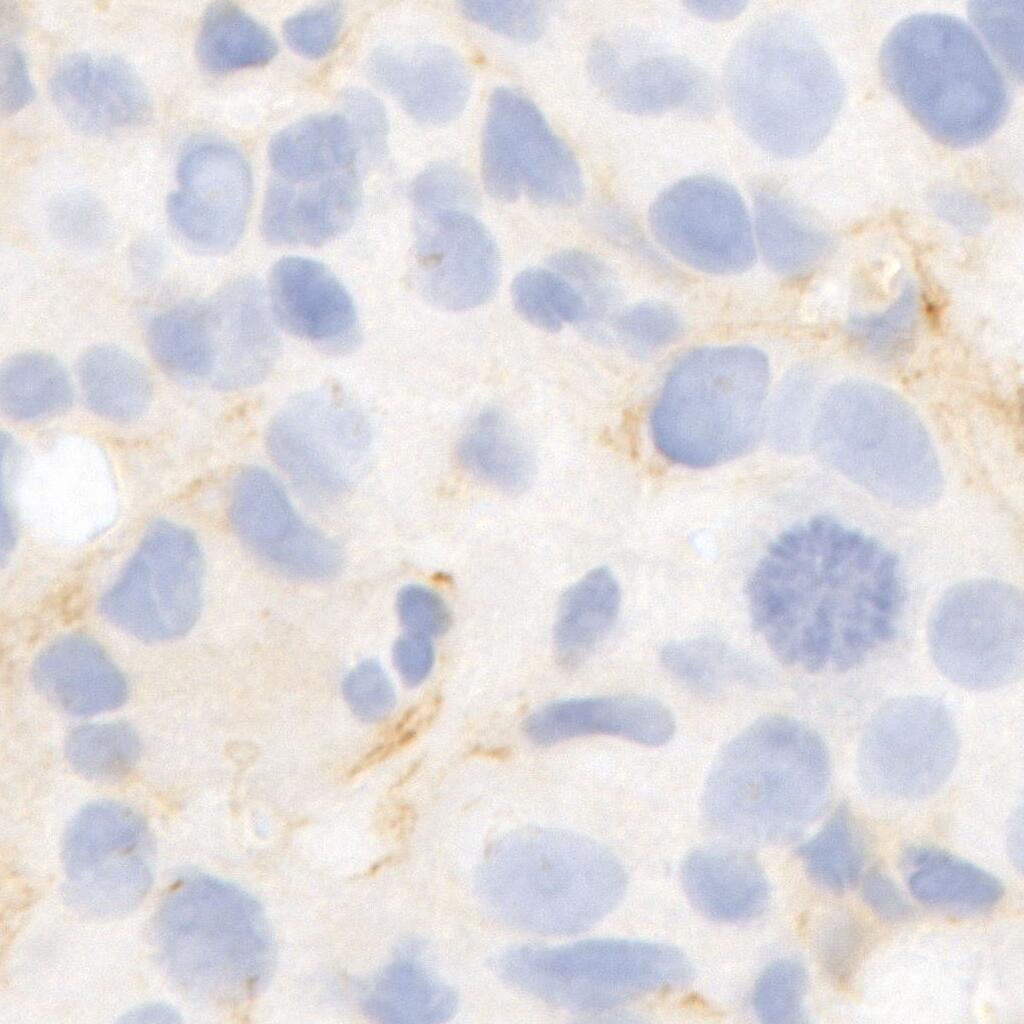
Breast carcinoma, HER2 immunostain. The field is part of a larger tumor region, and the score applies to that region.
The region scores 1+, which is negative.